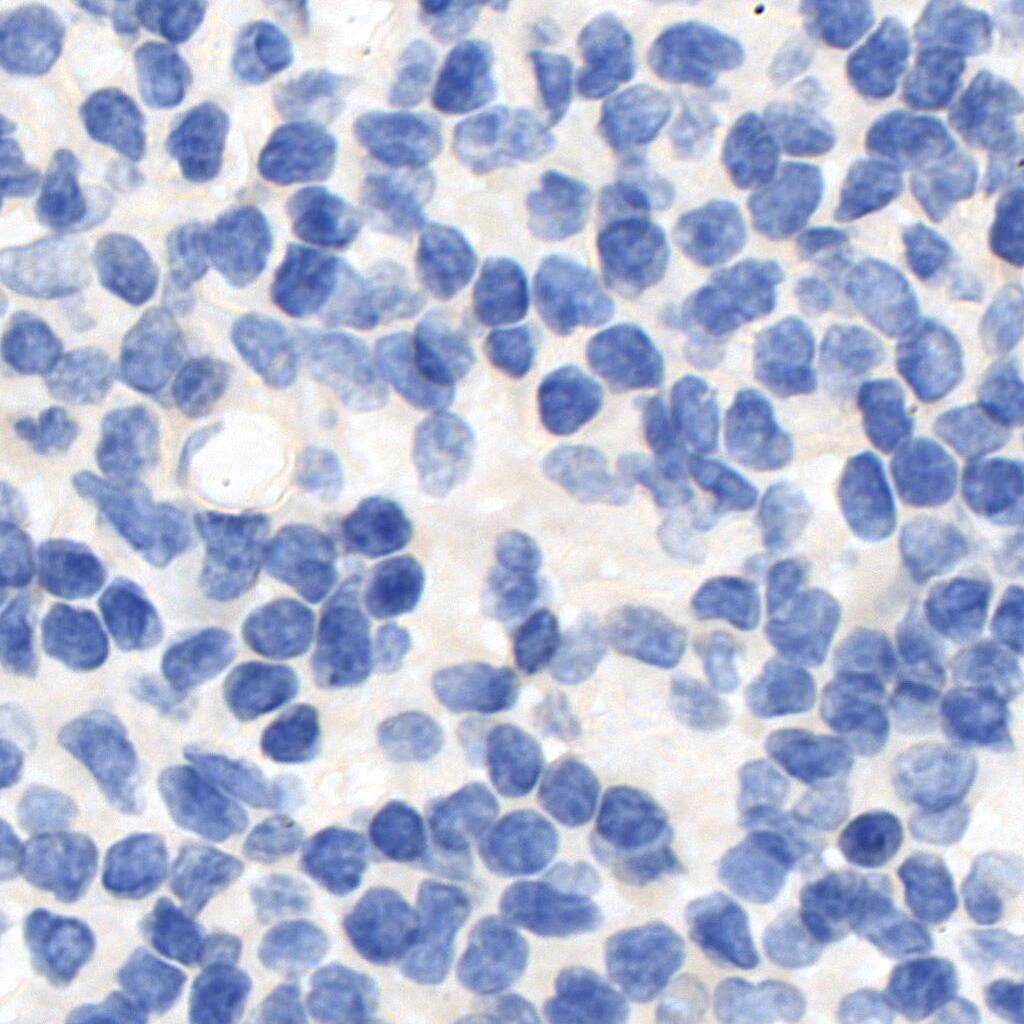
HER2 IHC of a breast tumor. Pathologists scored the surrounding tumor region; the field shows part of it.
The region scores 0, which is negative.